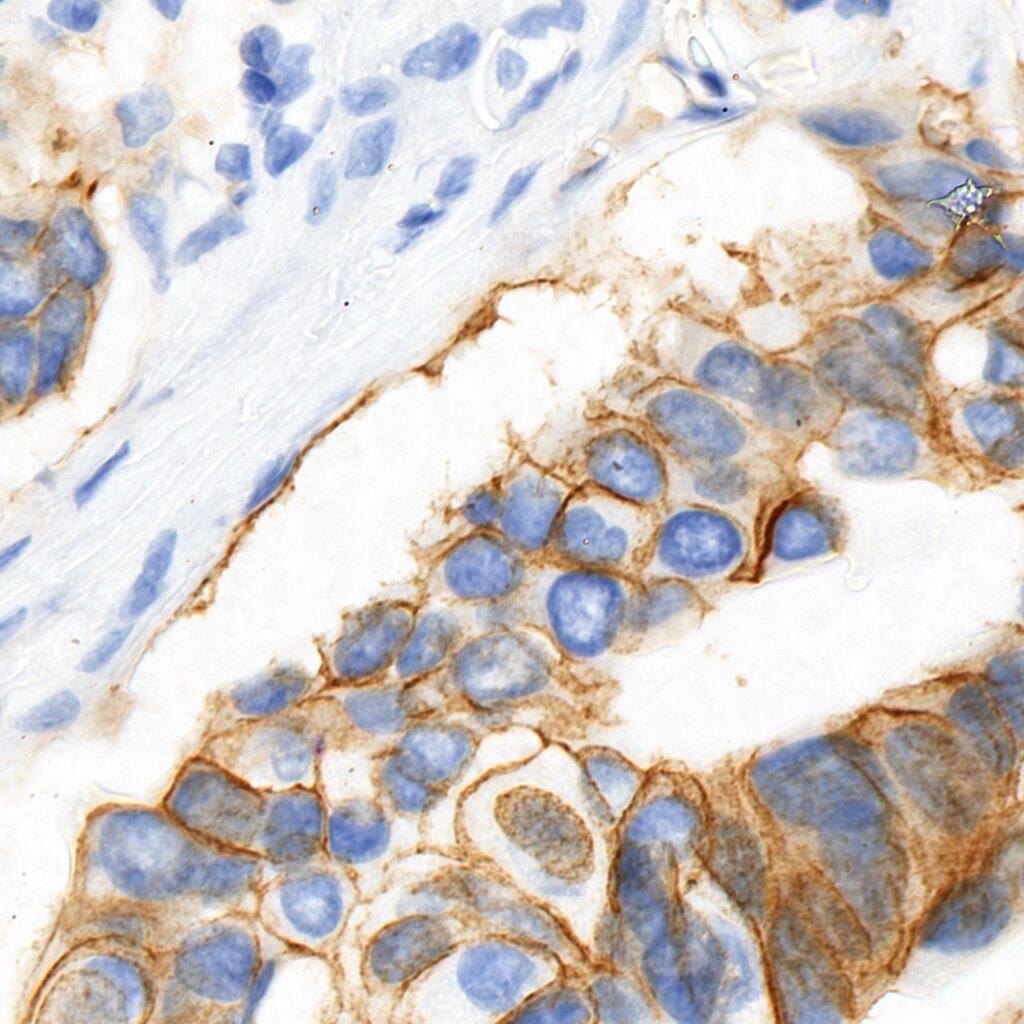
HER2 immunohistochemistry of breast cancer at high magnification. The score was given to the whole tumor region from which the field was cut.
IHC score of the tumor region: 2+
Interpretation: equivocal